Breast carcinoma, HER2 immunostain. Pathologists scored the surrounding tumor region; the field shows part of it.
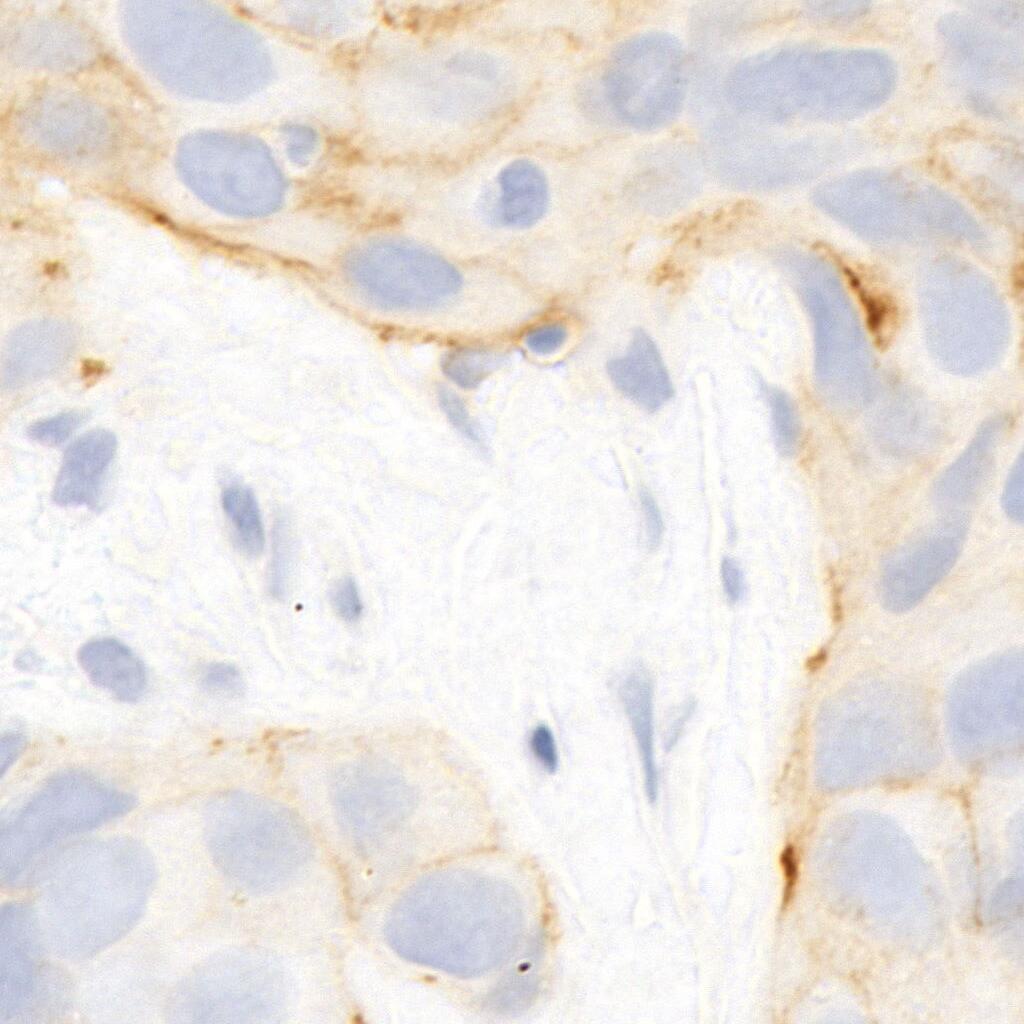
HER2 score of the region: 1+
Interpretation: negative